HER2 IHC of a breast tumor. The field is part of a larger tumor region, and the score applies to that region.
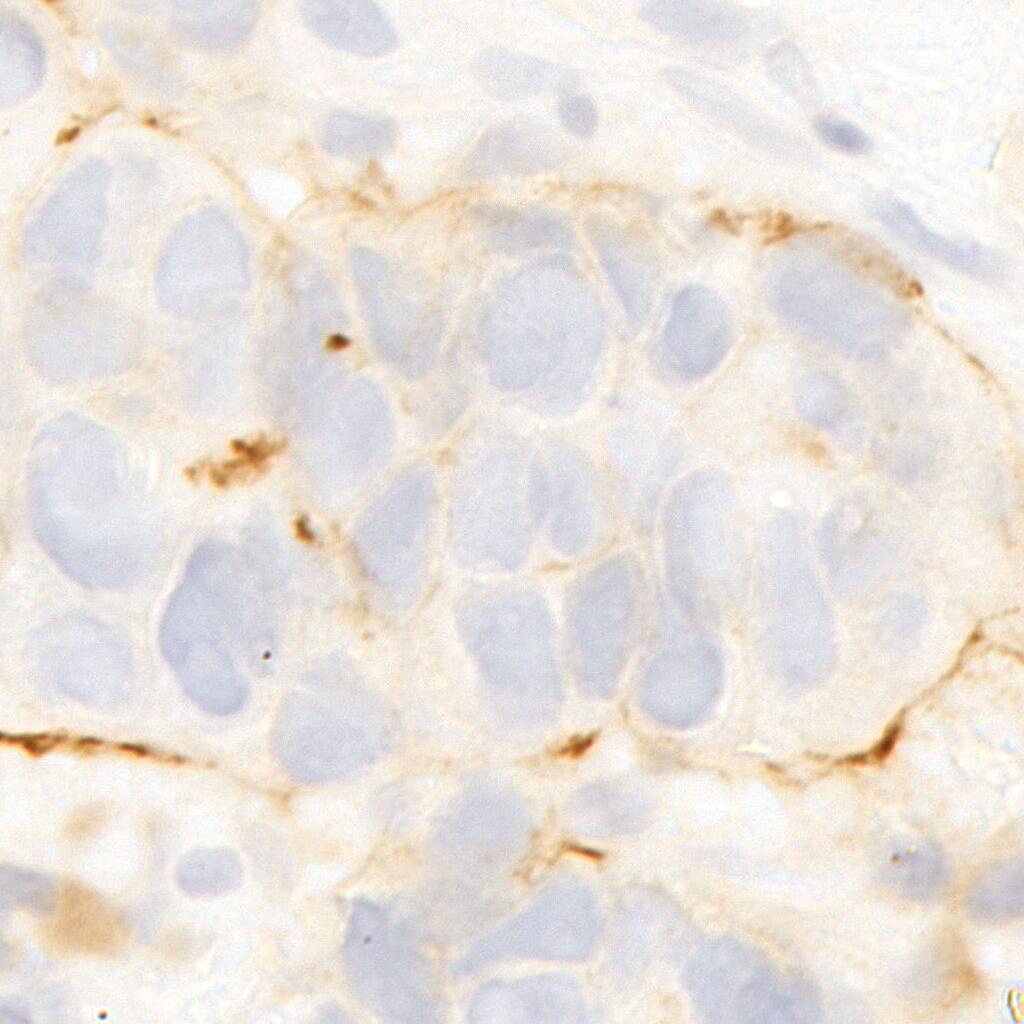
IHC score of the tumor region: 1+
Interpretation: negative